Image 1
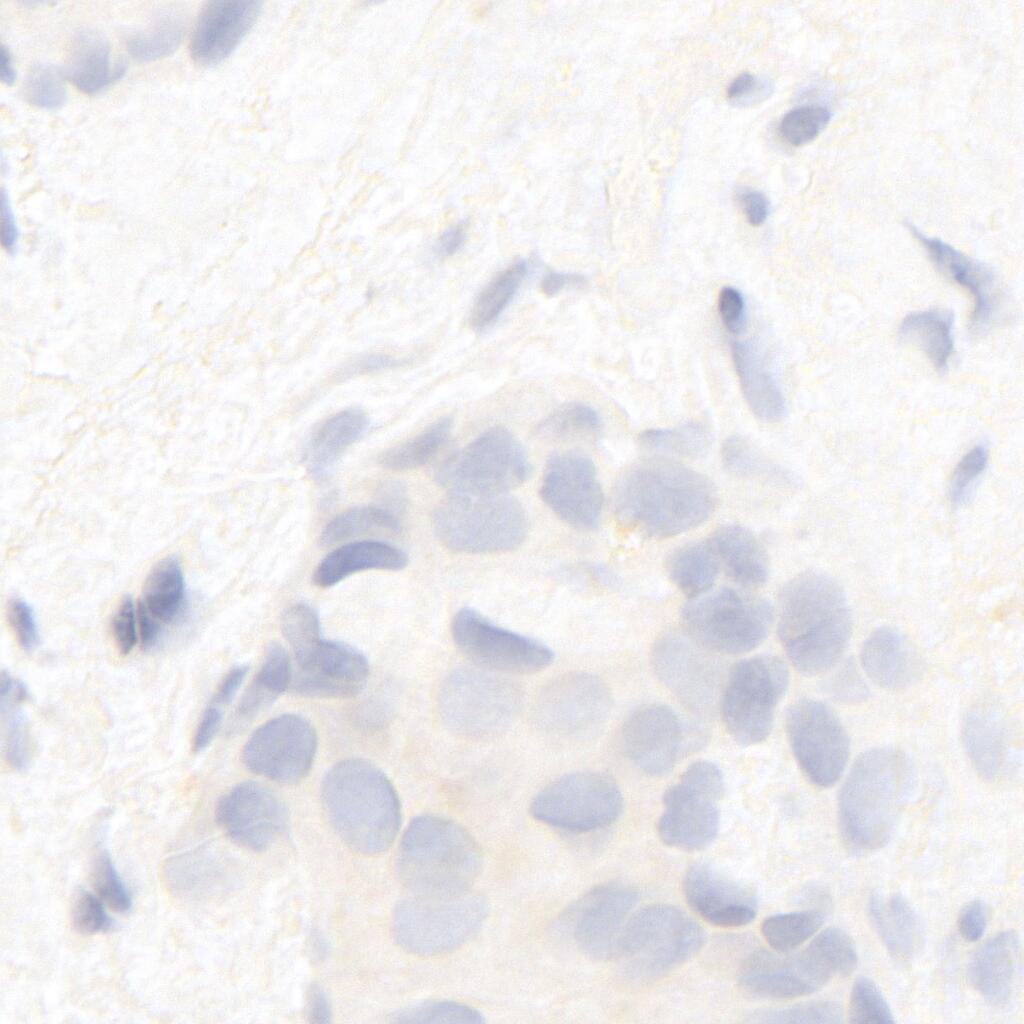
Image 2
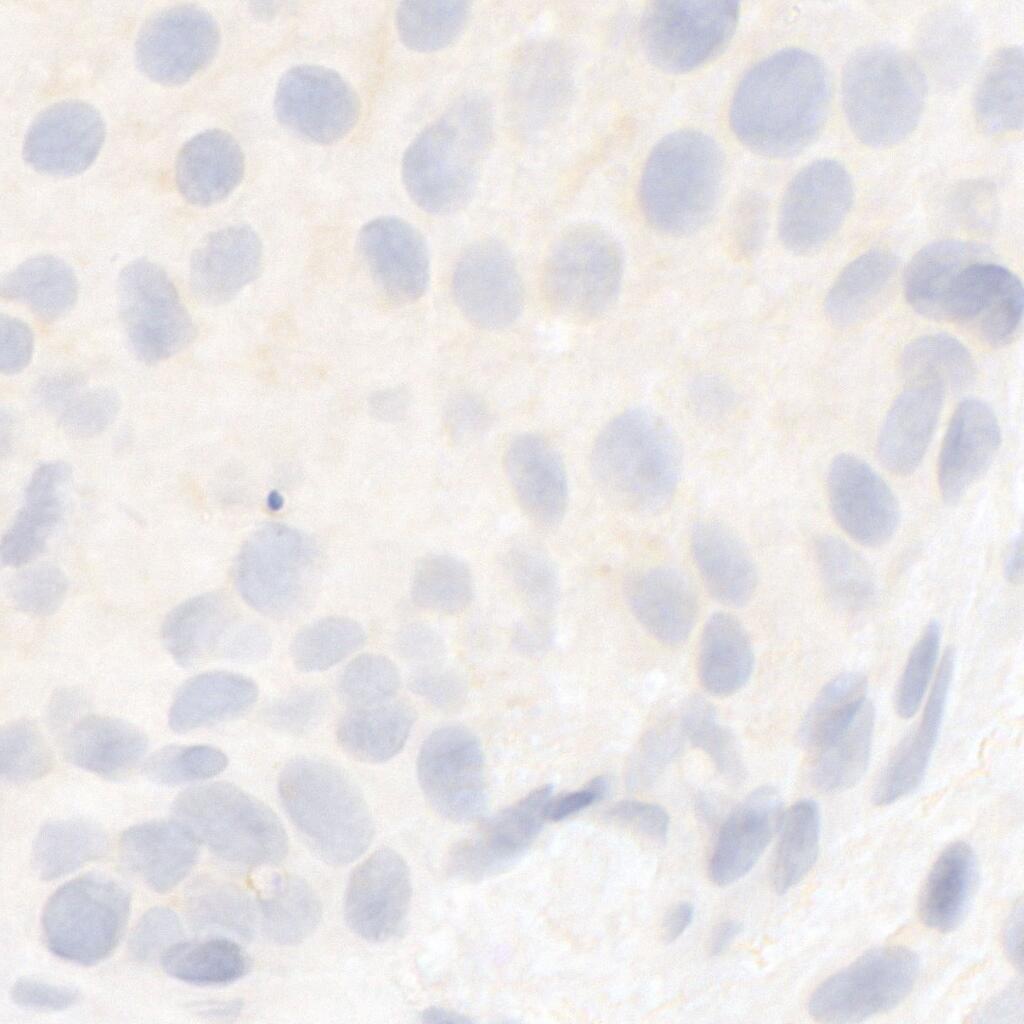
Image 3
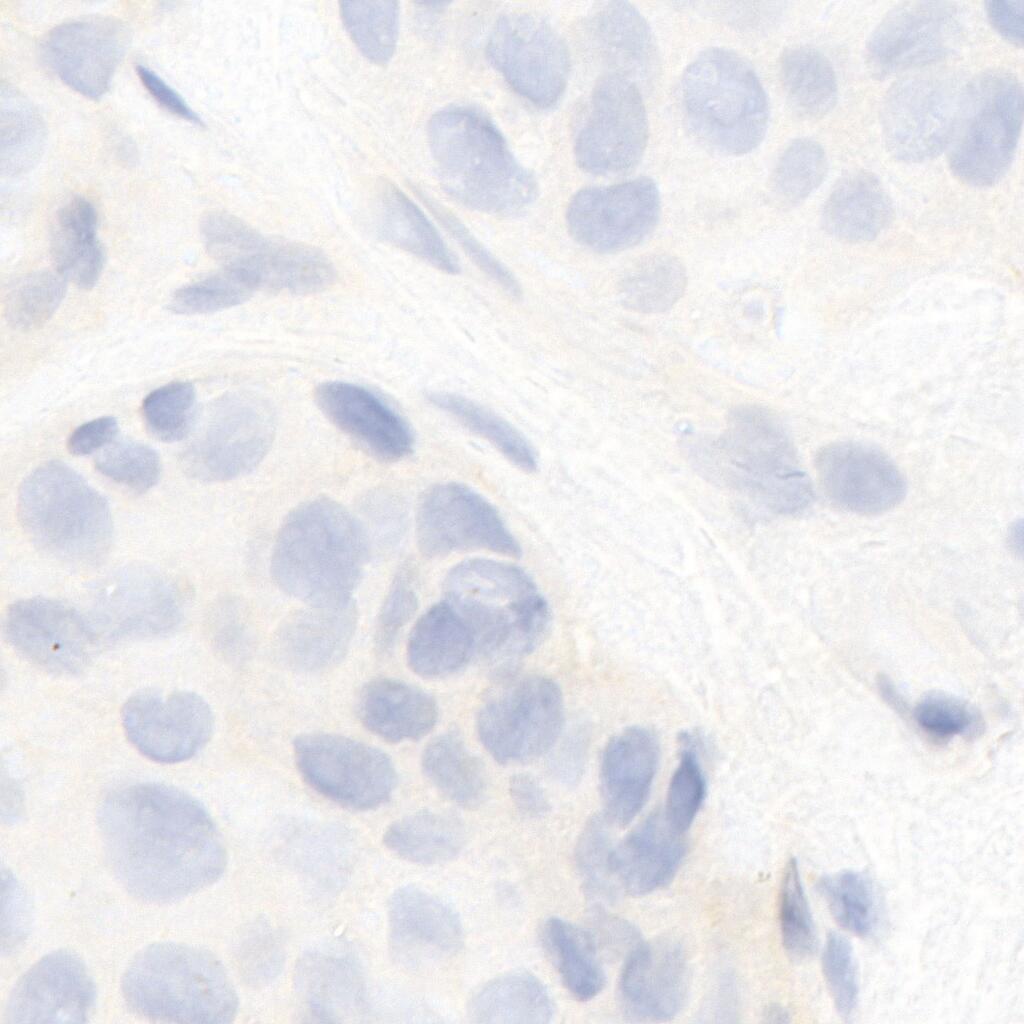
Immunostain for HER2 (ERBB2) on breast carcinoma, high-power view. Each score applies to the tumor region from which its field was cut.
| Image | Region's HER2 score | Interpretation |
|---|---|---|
| 1 | 0 | negative |
| 2 | 0 | negative |
| 3 | 0 | negative |